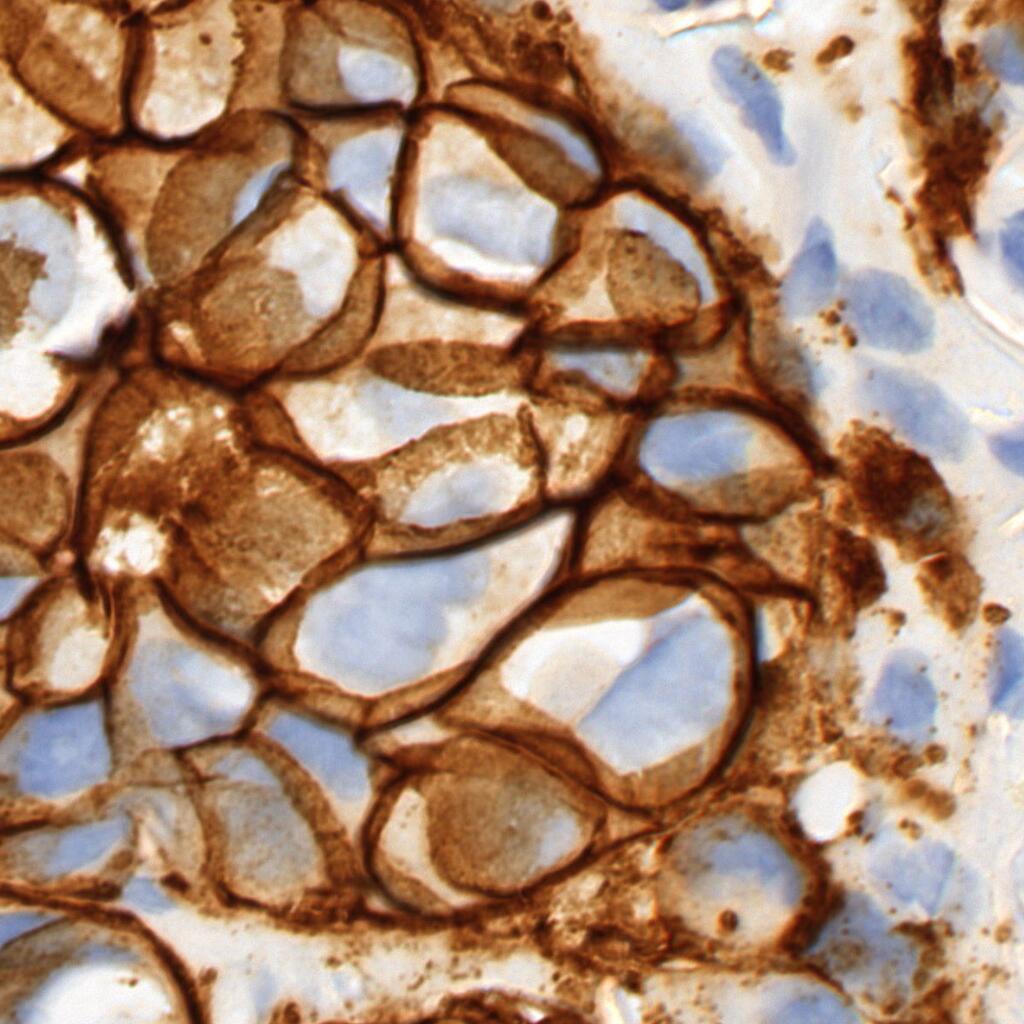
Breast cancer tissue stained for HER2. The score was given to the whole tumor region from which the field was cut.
The region is positive for HER2 by immunohistochemistry (score 3+).